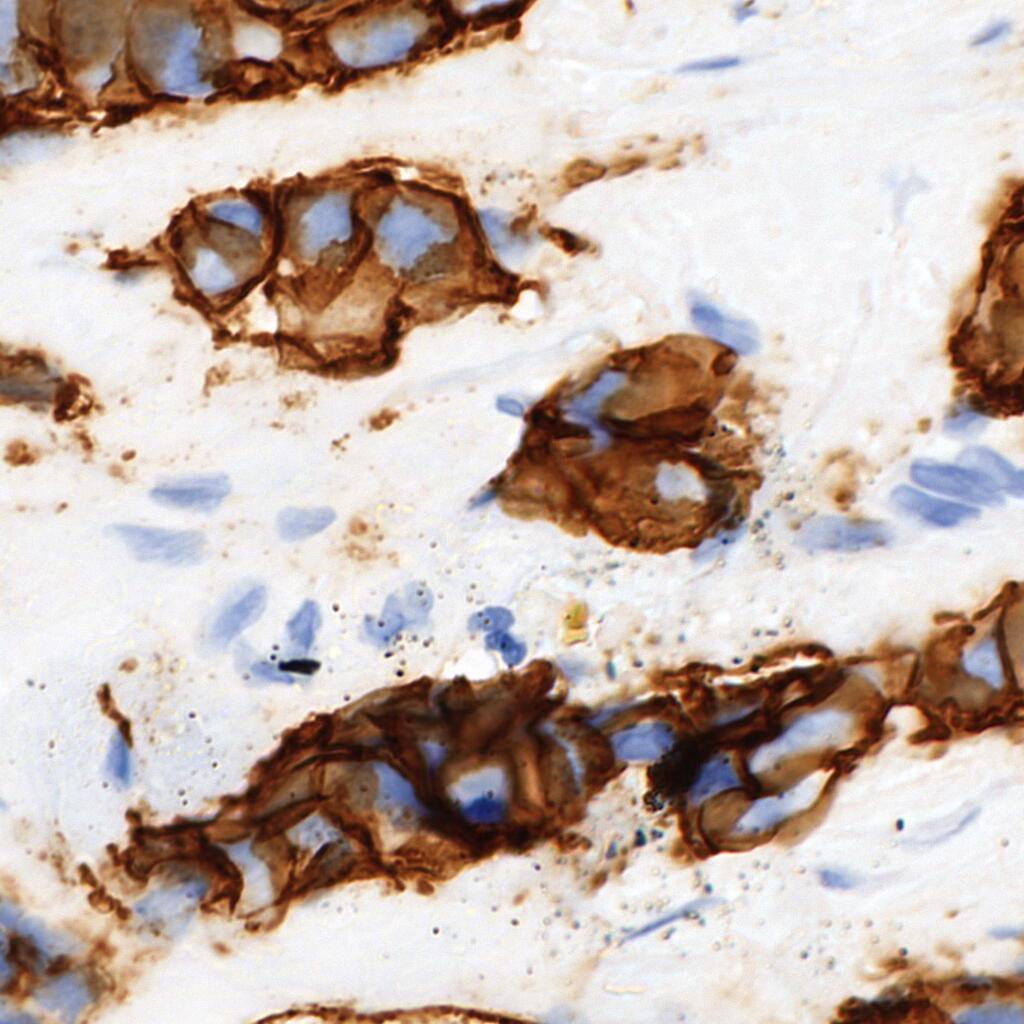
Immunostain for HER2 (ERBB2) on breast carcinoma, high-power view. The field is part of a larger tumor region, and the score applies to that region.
The region scores 3+, which is positive.